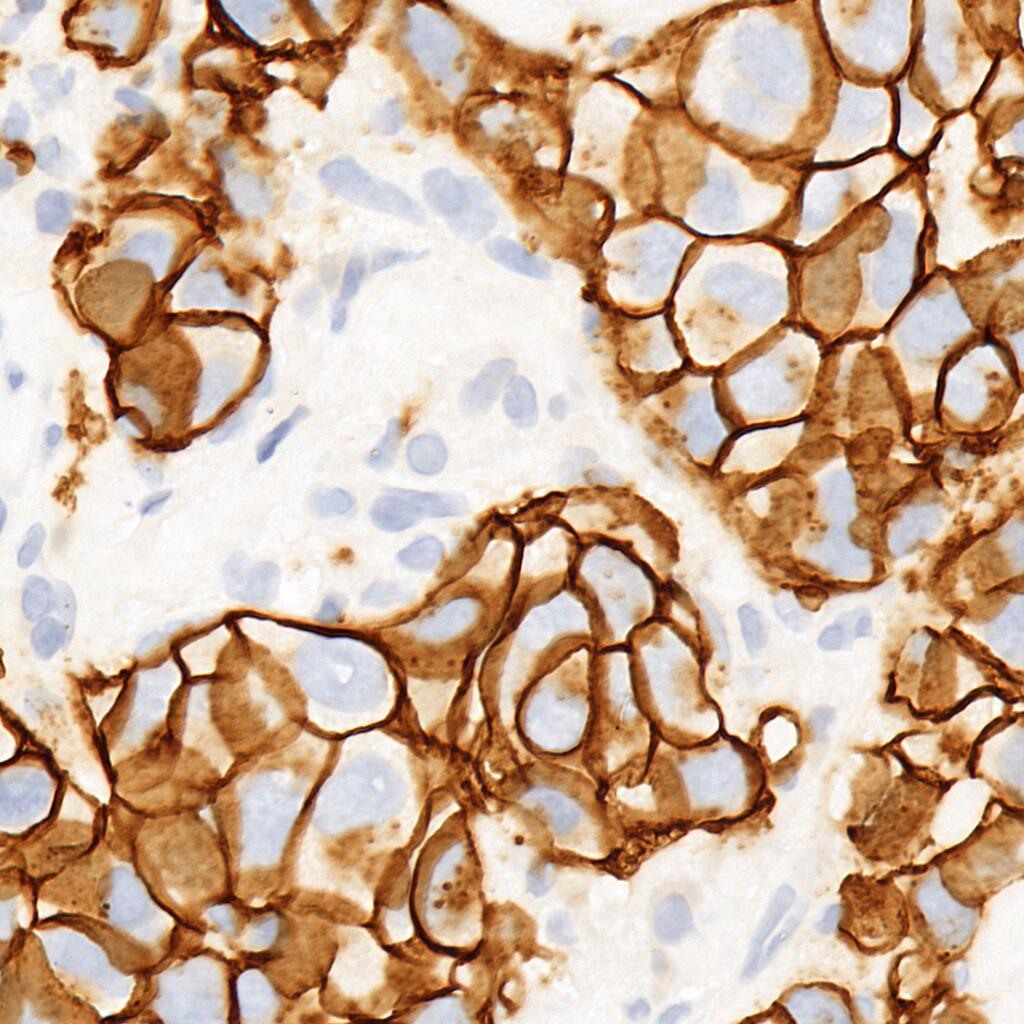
HER2 IHC of a breast tumor.
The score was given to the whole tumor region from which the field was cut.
The region scores 3+, a score defined as strong, complete circumferential membrane staining in more than 10% of tumor cells. The result is positive.